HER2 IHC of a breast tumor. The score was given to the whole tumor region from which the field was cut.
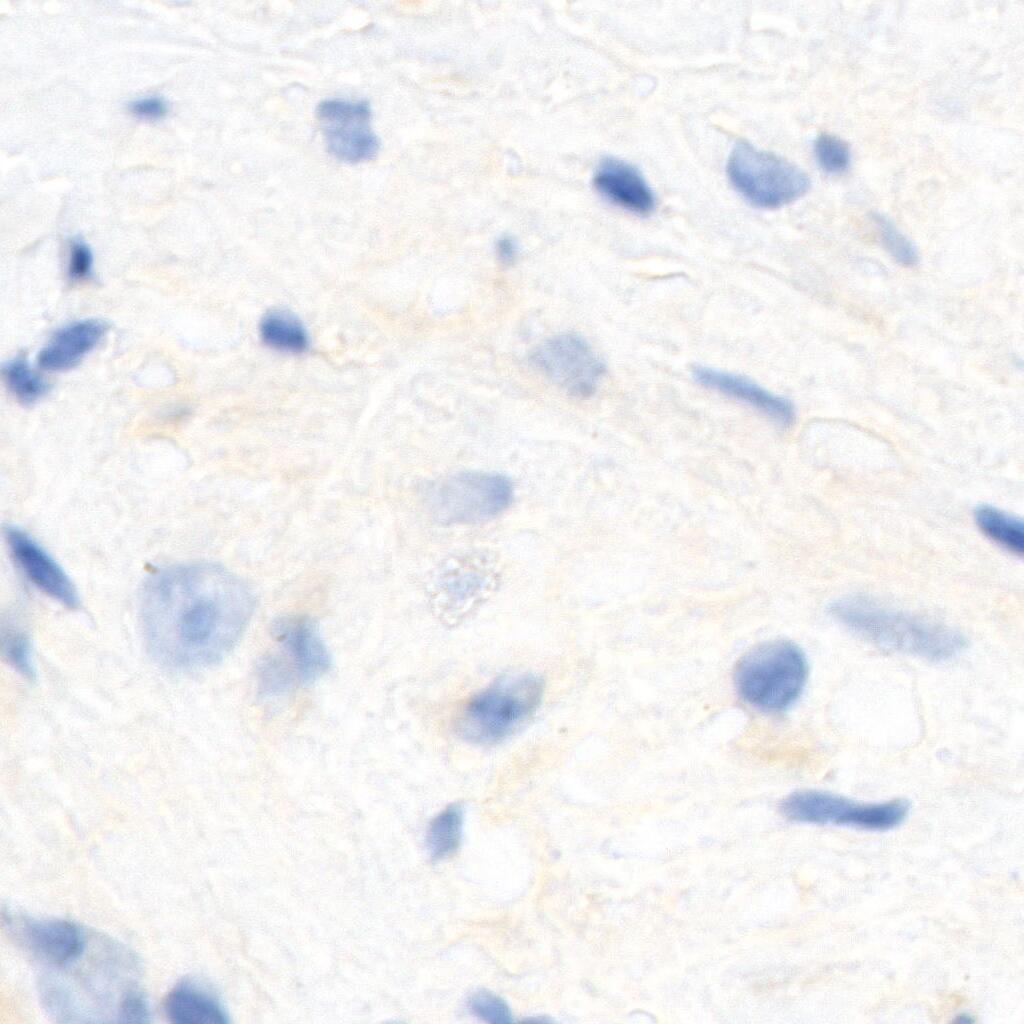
The region scores 0, which is negative.